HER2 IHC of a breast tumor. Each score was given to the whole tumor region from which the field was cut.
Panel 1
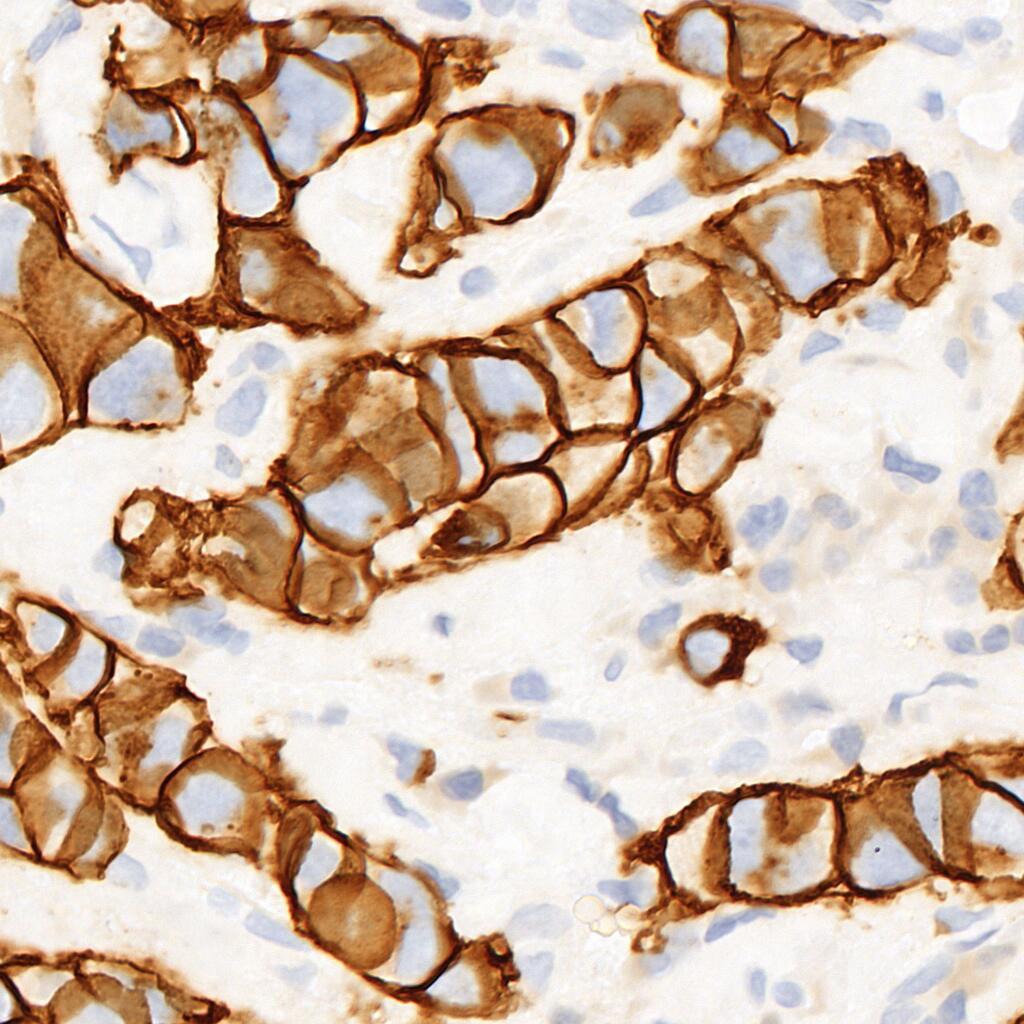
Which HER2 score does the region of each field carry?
Region's HER2 IHC score: 3+, positive.
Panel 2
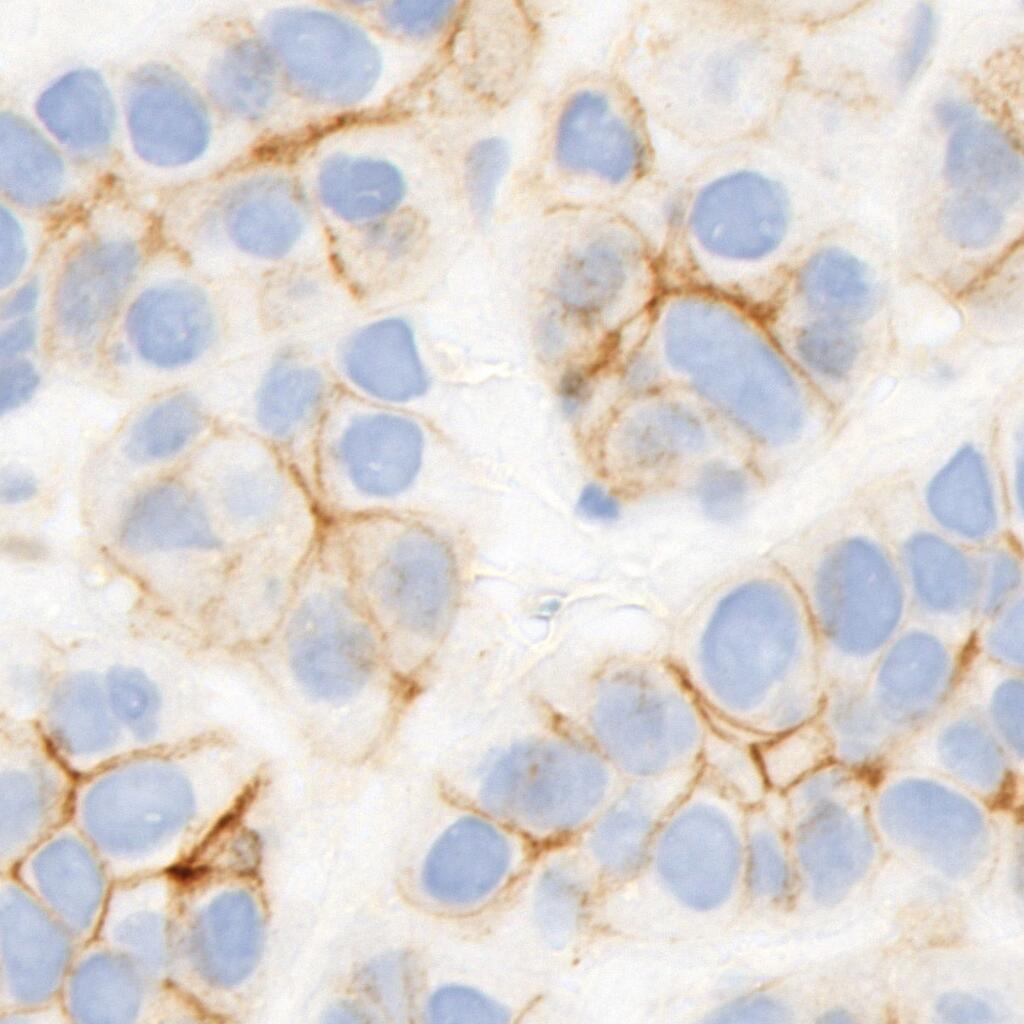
The region scores 1+, which is negative.
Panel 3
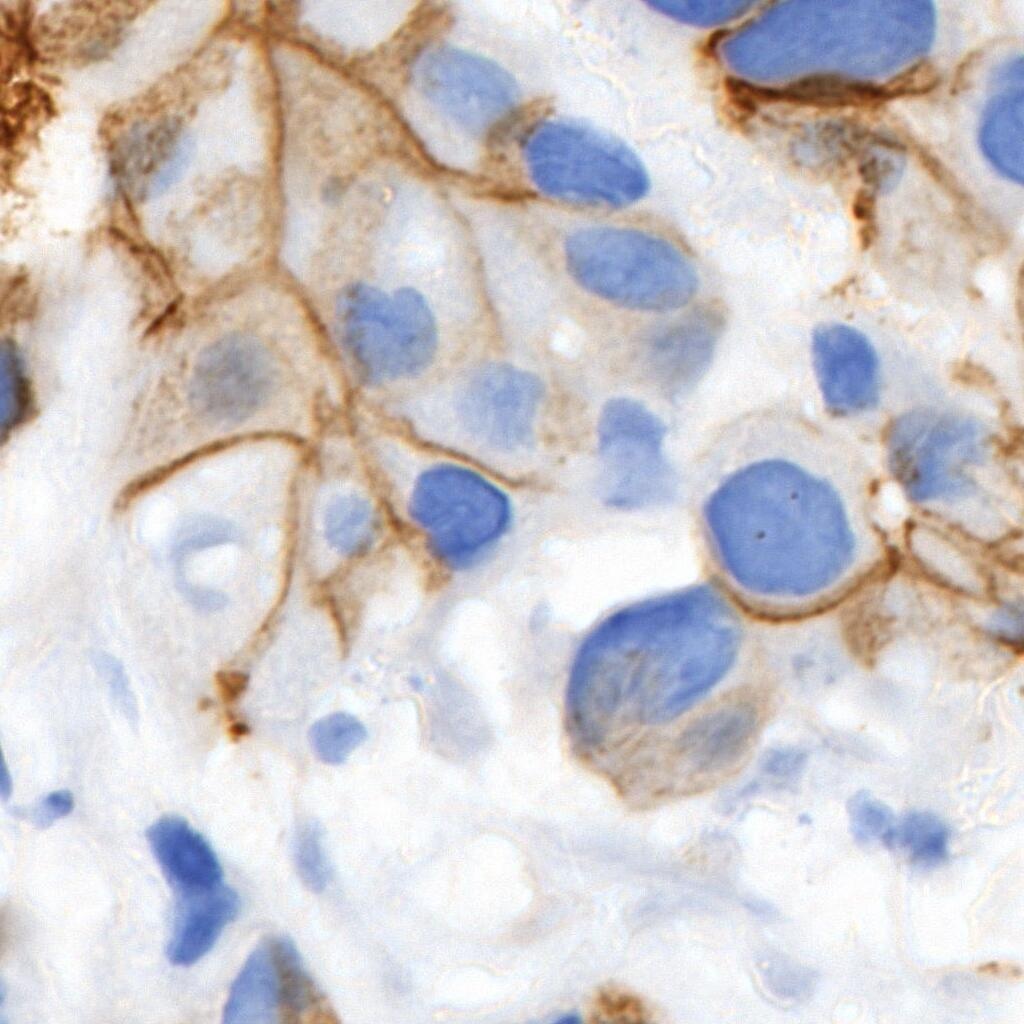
HER2 score of the region: 2+, equivocal. This score means weak to moderate complete membrane staining in more than 10% of tumor cells.
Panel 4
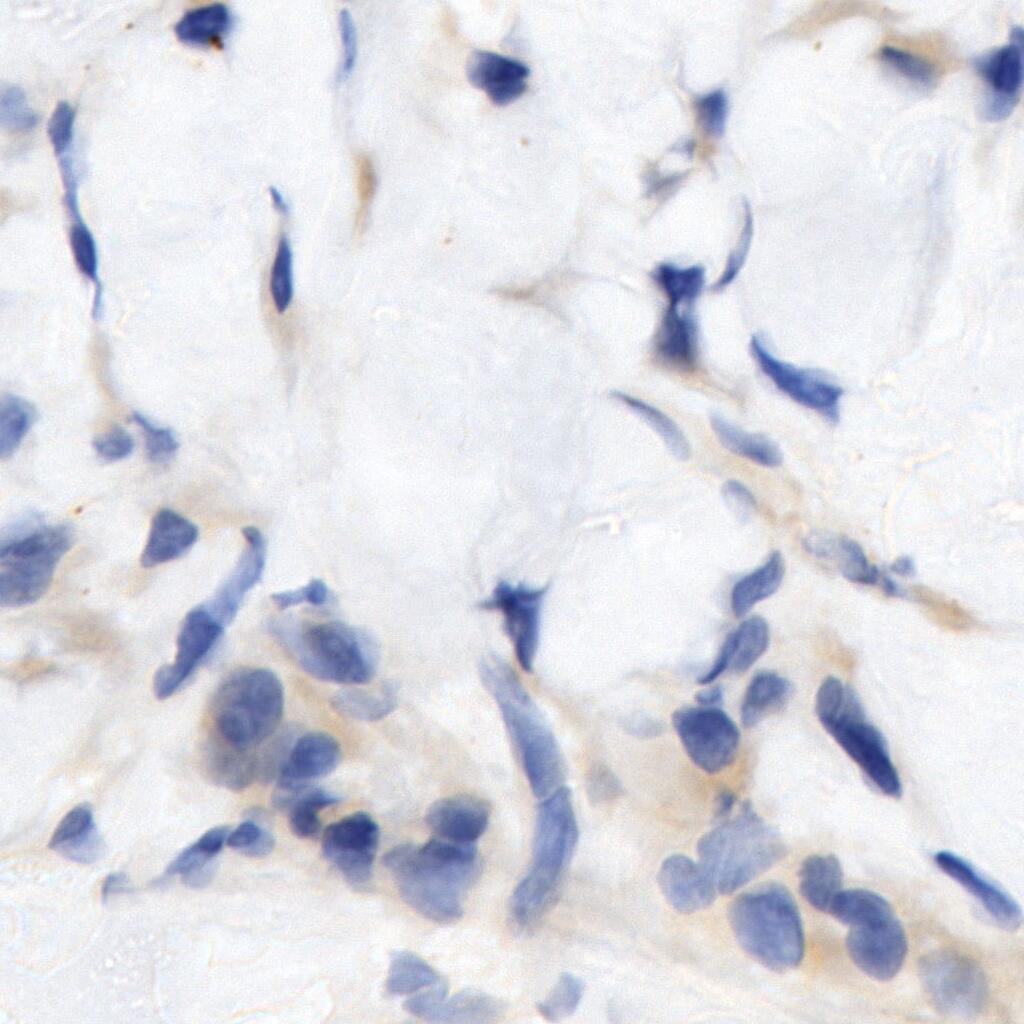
Region's HER2 IHC score: 0, negative.